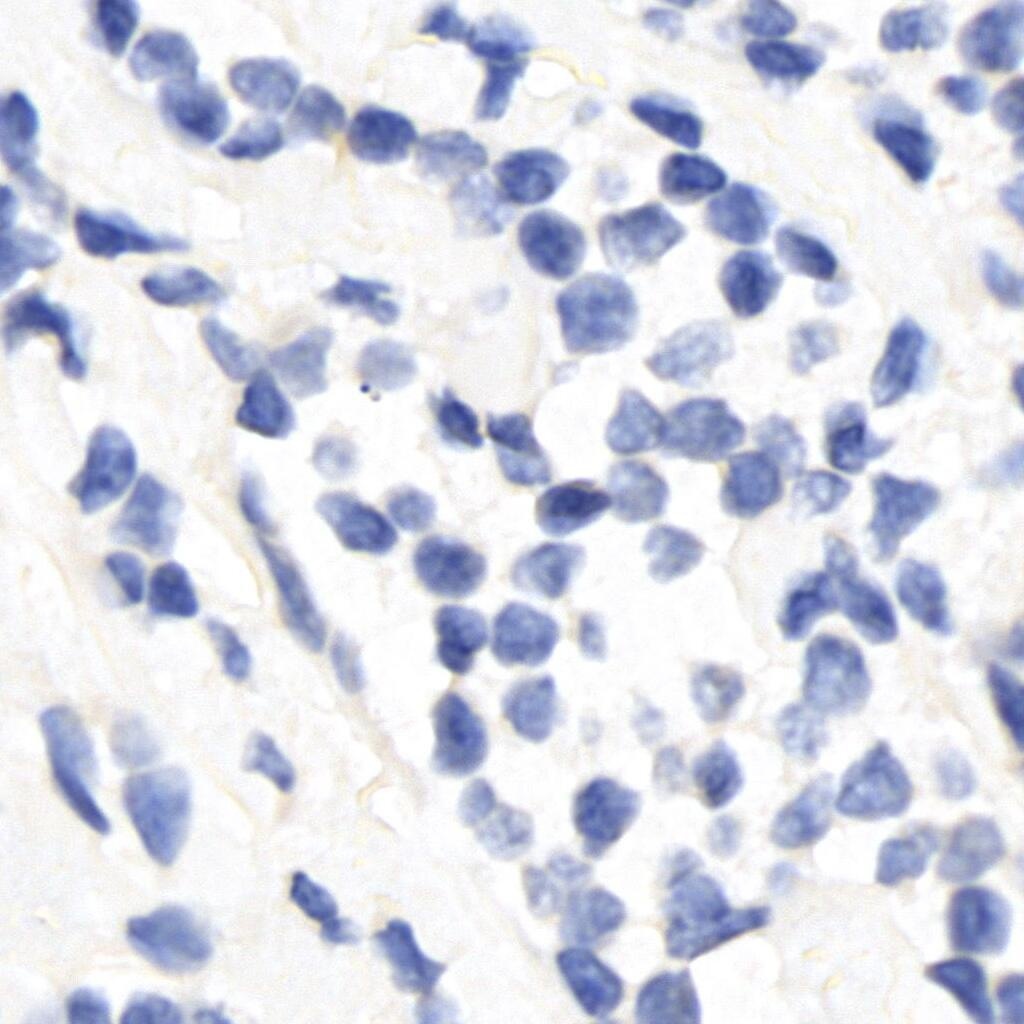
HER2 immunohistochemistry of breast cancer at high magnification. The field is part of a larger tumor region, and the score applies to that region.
{"region_her2_score": "0", "interpretation": "negative"}